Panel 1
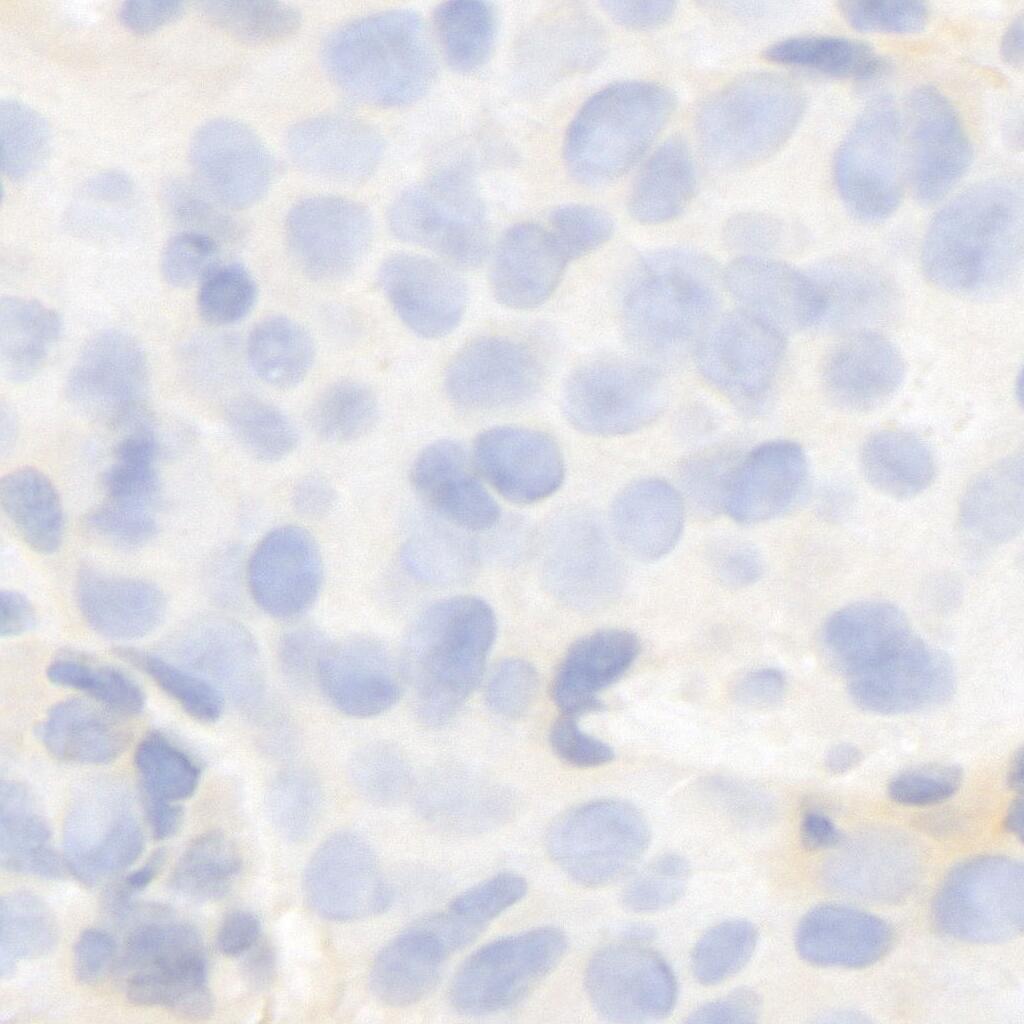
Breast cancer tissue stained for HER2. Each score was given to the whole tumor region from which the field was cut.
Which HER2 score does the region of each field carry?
IHC score of the tumor region: 0 (negative).
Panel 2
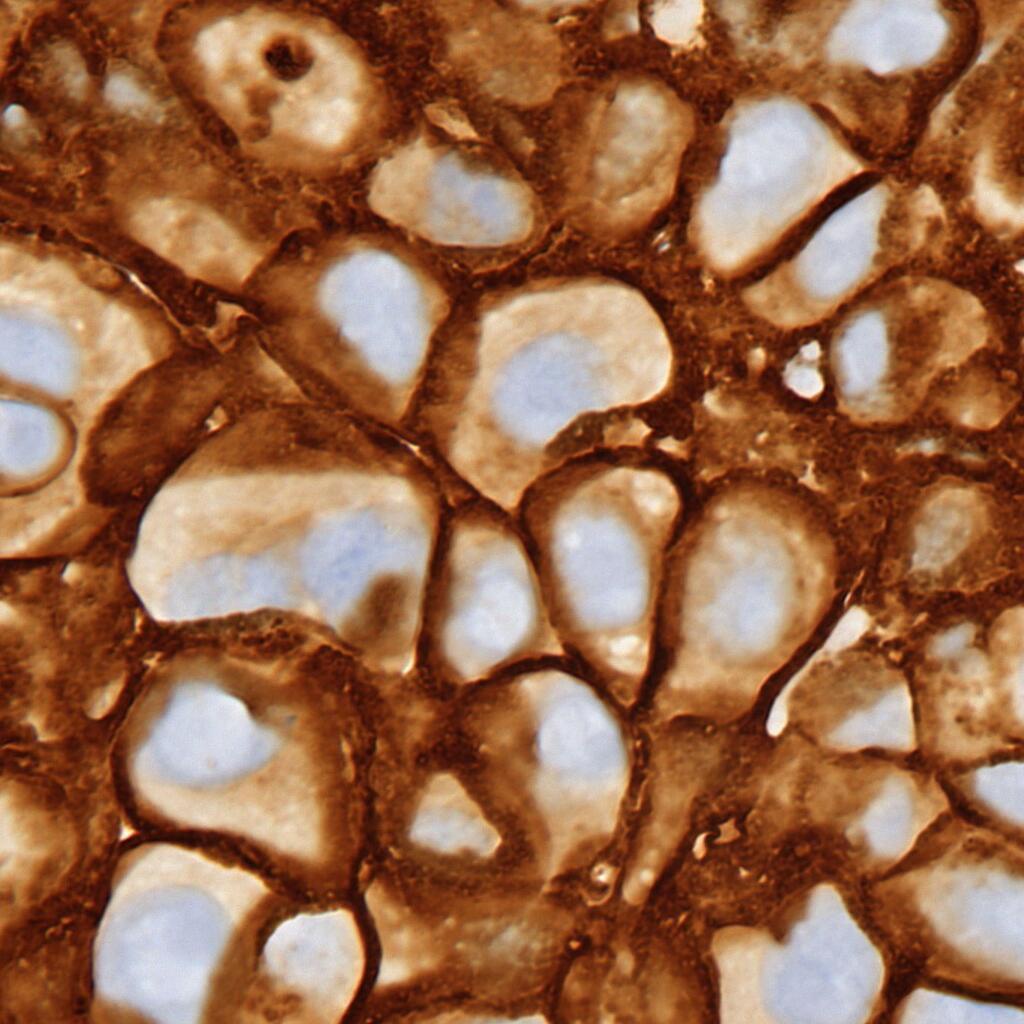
The region scores 3+, a score defined as intense, complete circumferential membrane staining in over 10% of tumor cells. The result is positive.
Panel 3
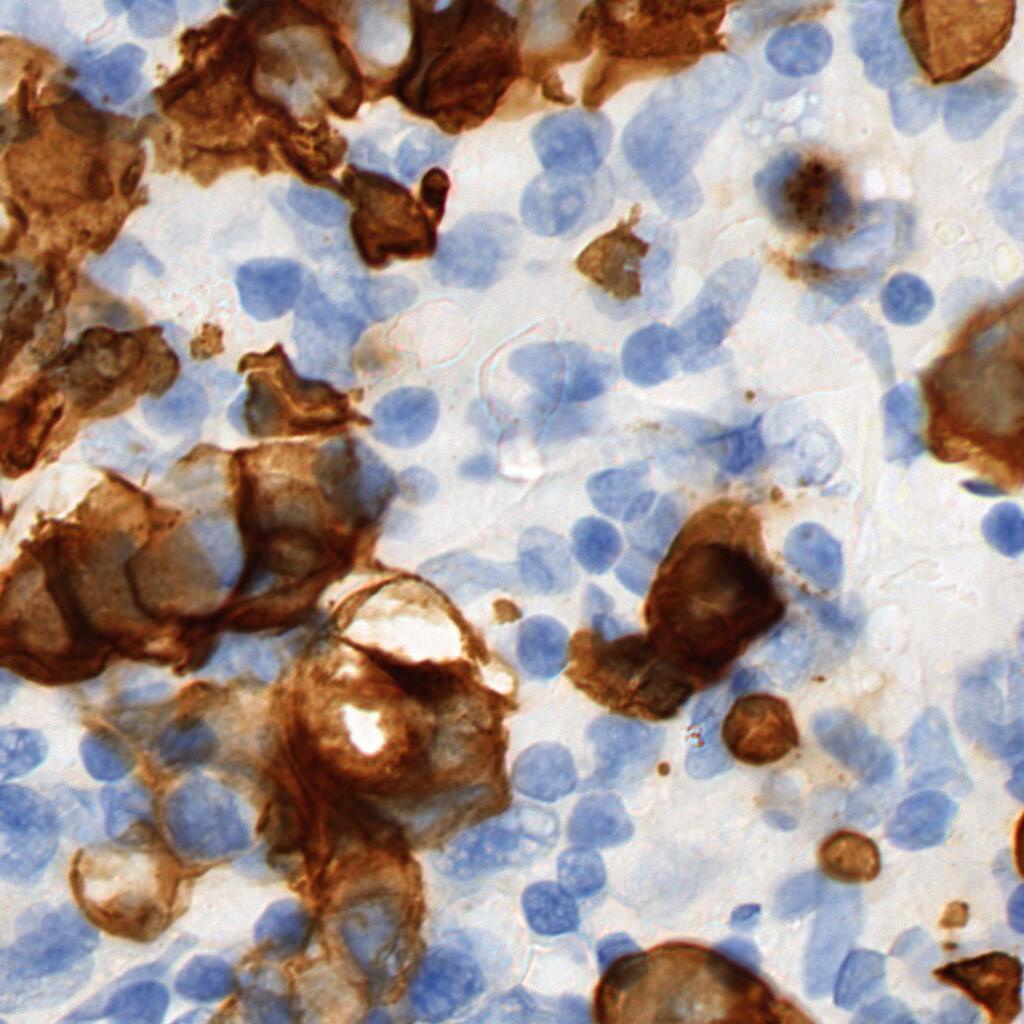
The region scores 3+, which is positive.
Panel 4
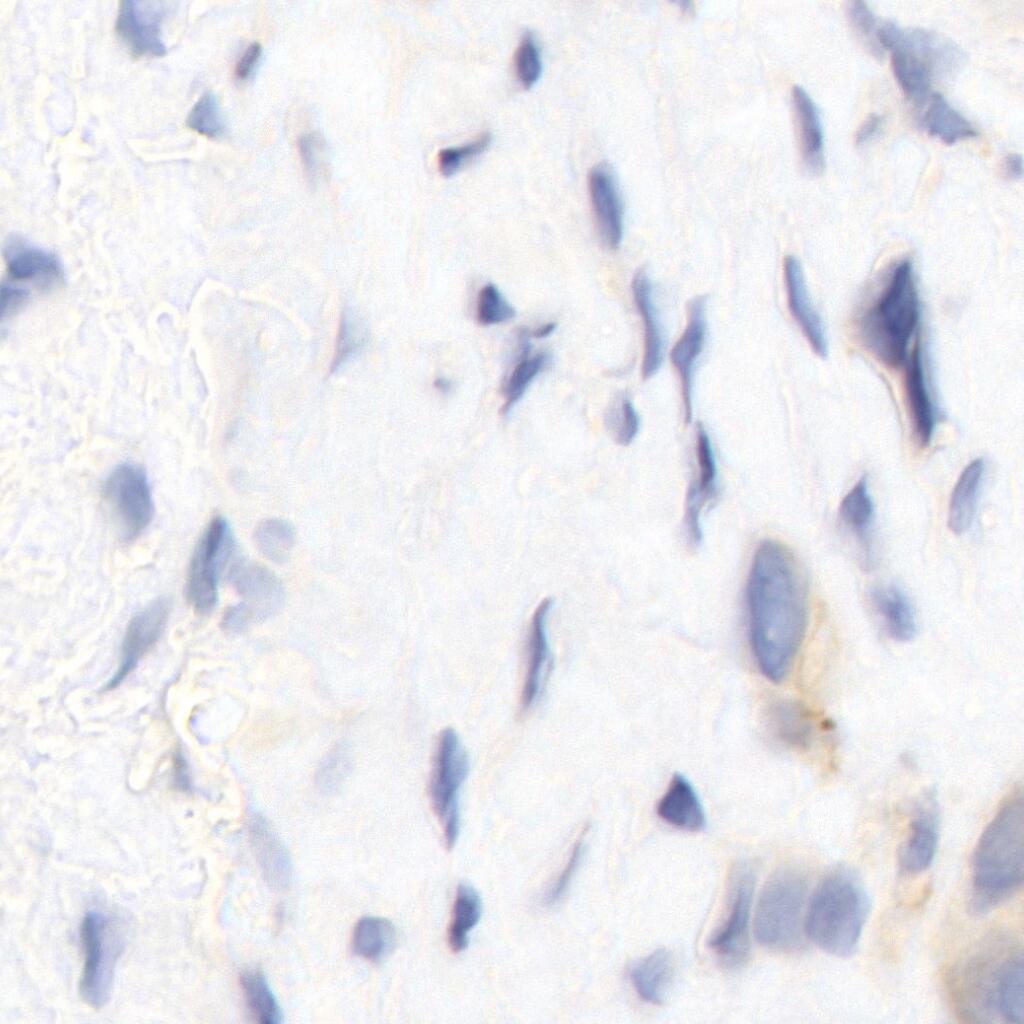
The region scores 1+, which is negative.